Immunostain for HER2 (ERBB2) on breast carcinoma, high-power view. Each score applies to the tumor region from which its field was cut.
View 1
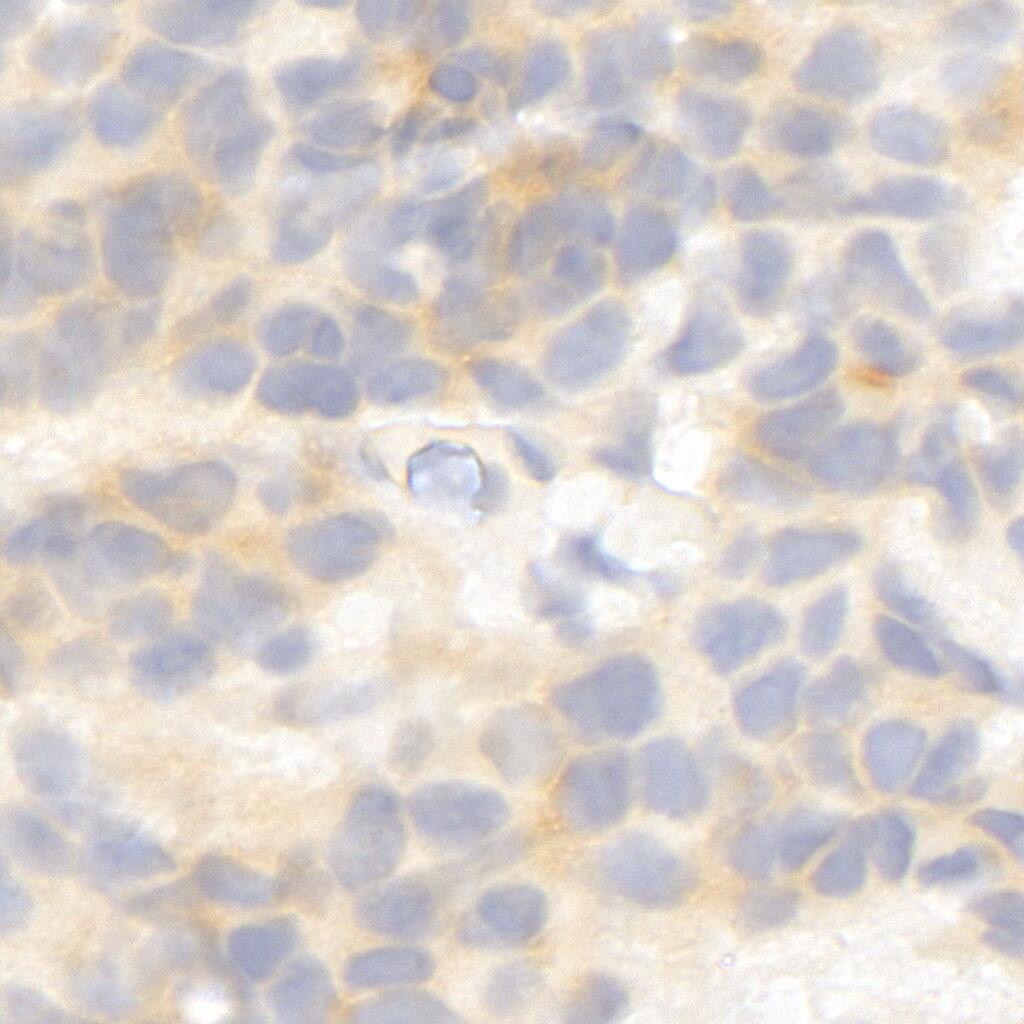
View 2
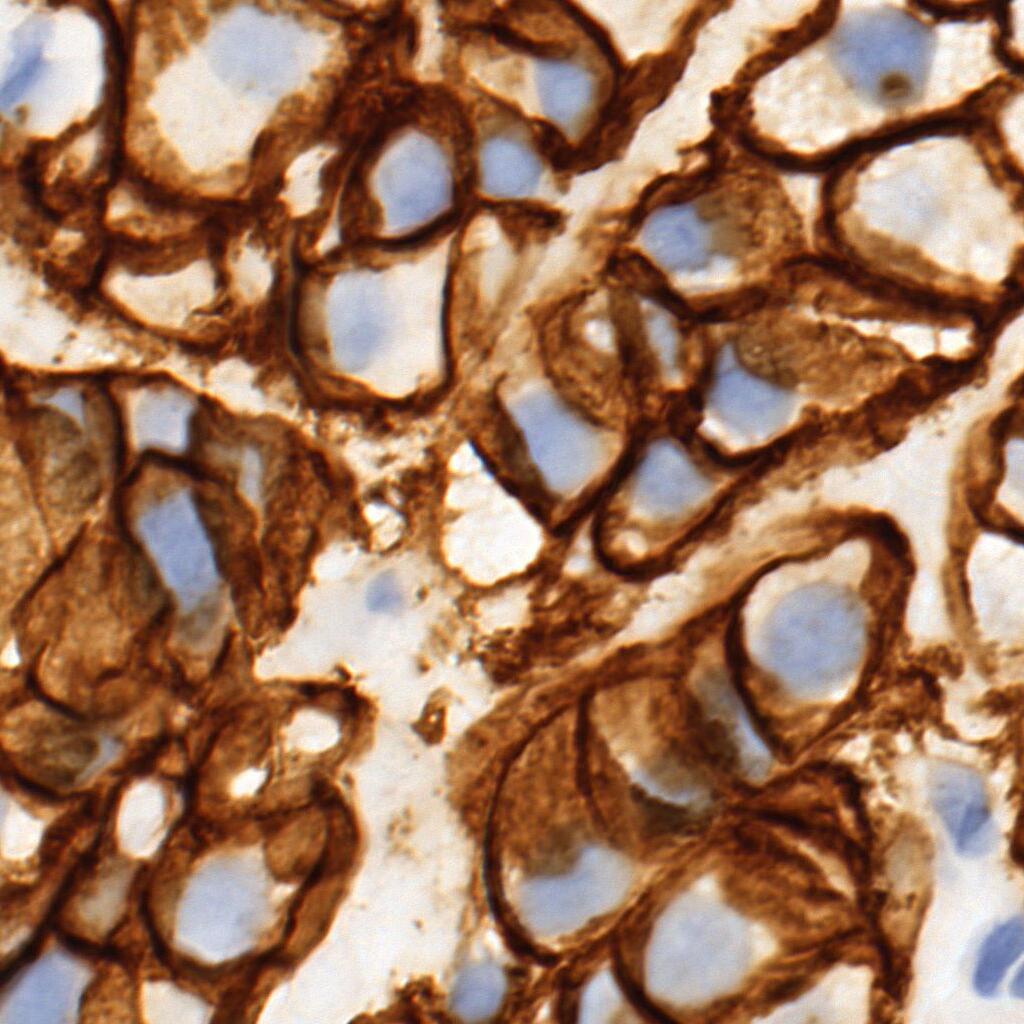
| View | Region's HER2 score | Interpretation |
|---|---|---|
| 1 | 0 | negative |
| 2 | 3+ | positive |